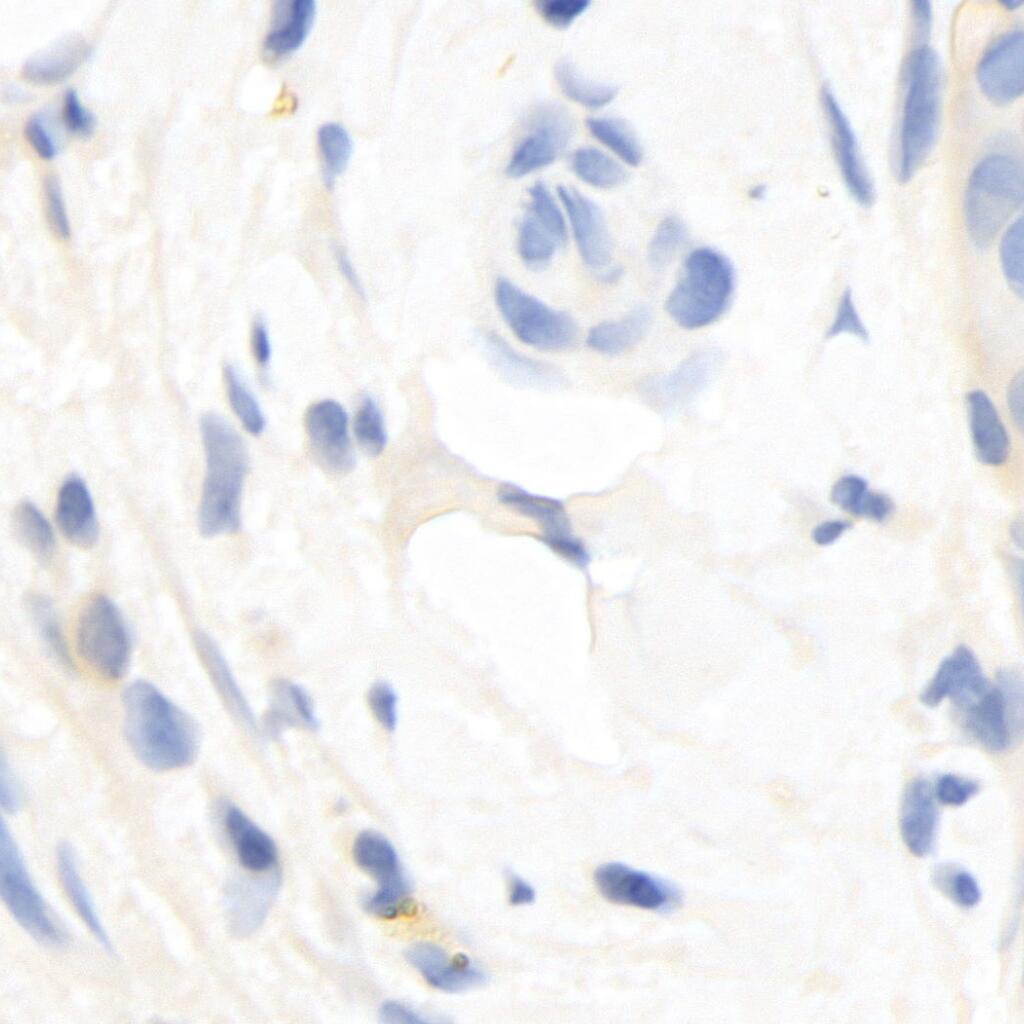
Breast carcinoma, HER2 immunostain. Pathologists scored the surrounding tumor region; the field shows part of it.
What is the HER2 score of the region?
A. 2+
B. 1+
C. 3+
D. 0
D. 0